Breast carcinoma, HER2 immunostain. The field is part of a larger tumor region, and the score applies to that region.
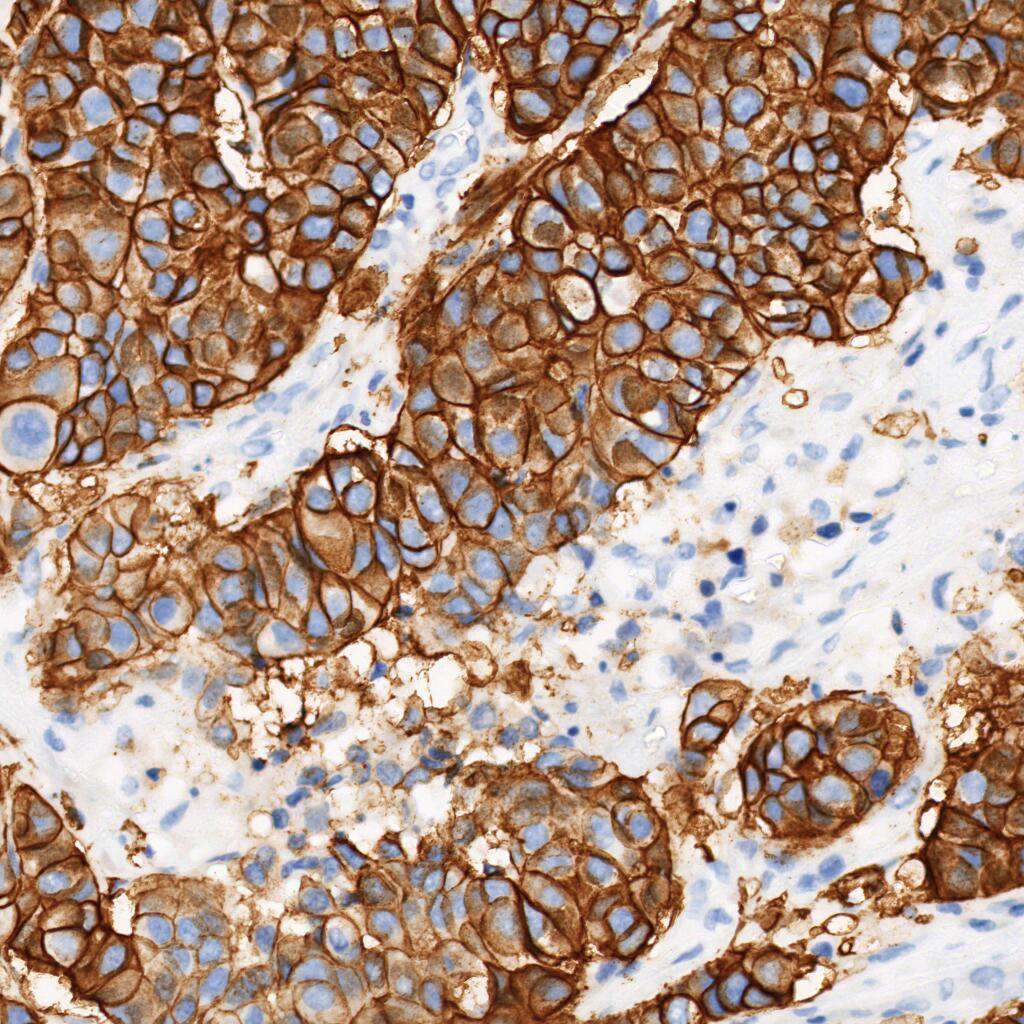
HER2 score of the region: 3+
Interpretation: positive